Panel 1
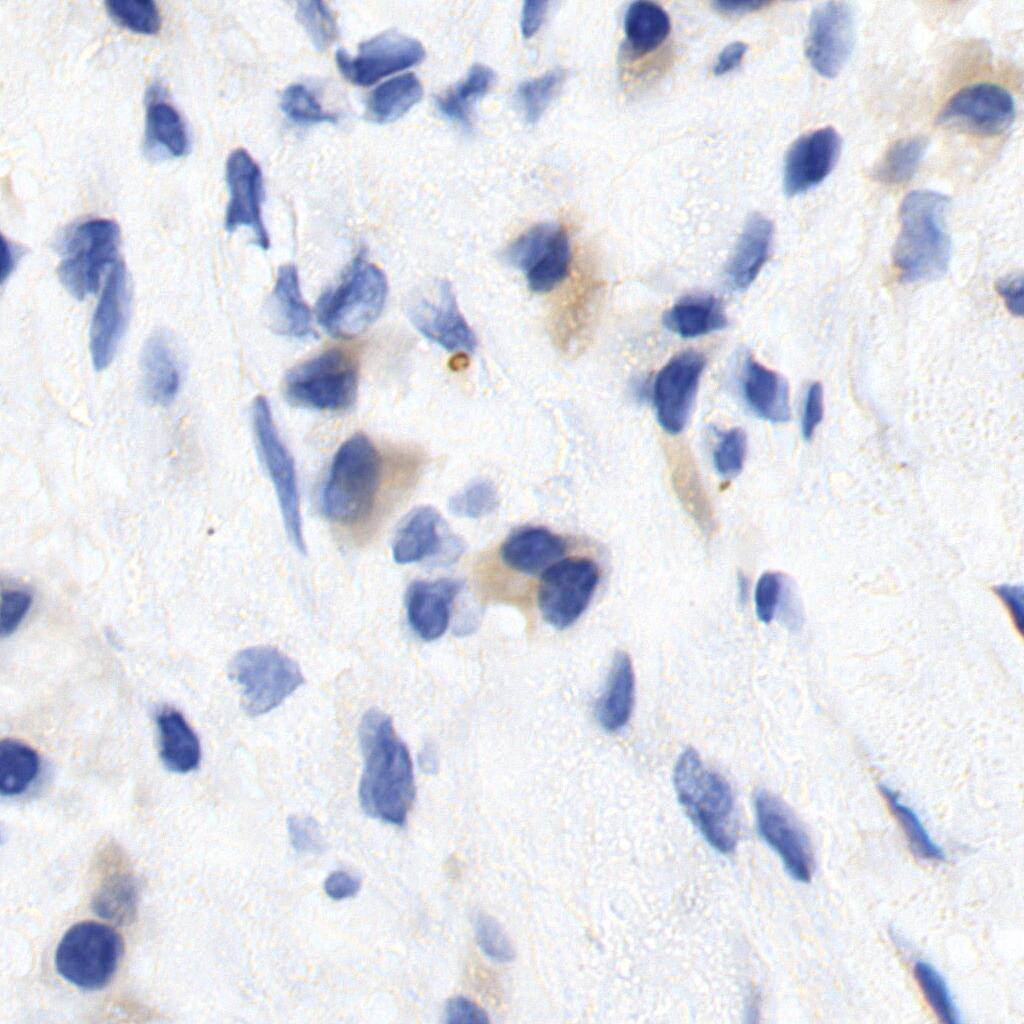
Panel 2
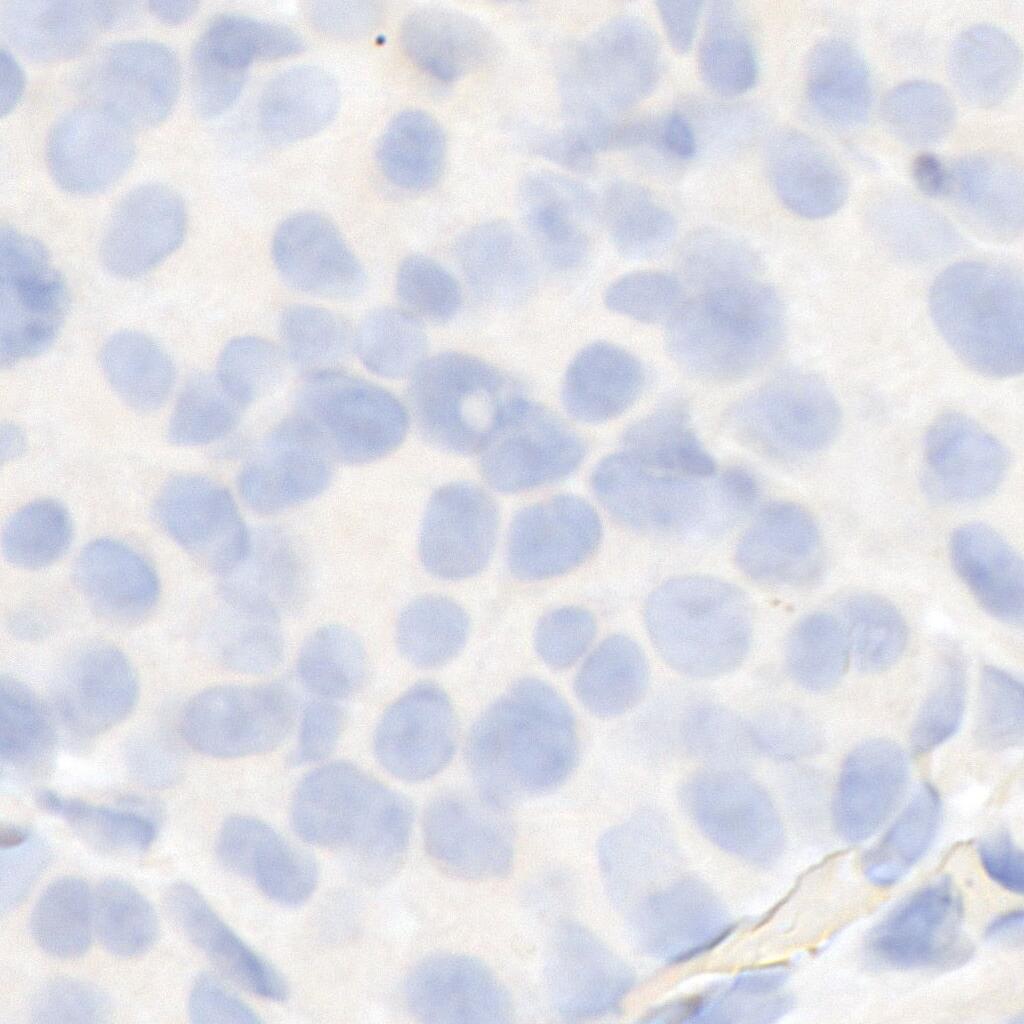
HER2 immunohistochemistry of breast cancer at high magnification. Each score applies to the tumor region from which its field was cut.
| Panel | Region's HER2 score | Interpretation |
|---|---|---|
| 1 | 0 | negative |
| 2 | 0 | negative |